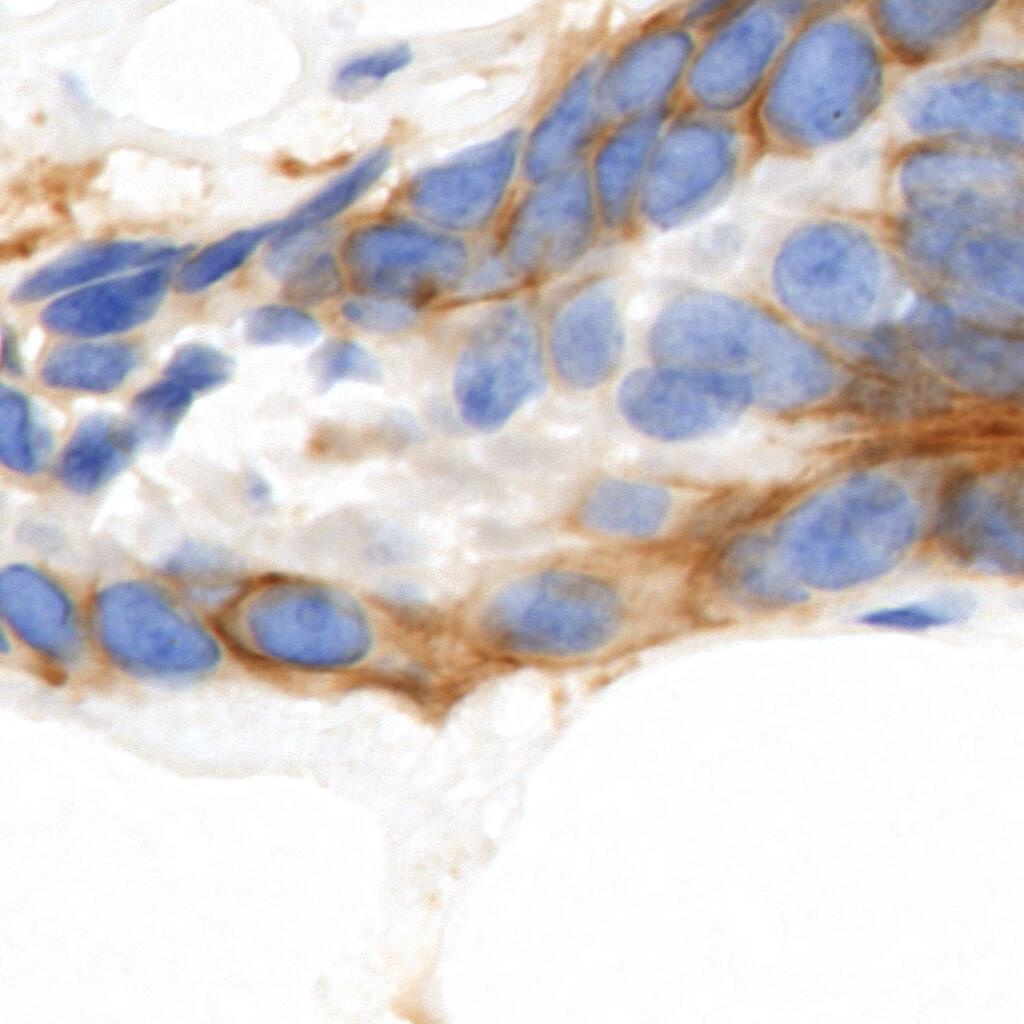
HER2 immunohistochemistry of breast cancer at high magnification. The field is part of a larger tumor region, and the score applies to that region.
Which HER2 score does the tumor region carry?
The region scores 2+, which is equivocal.